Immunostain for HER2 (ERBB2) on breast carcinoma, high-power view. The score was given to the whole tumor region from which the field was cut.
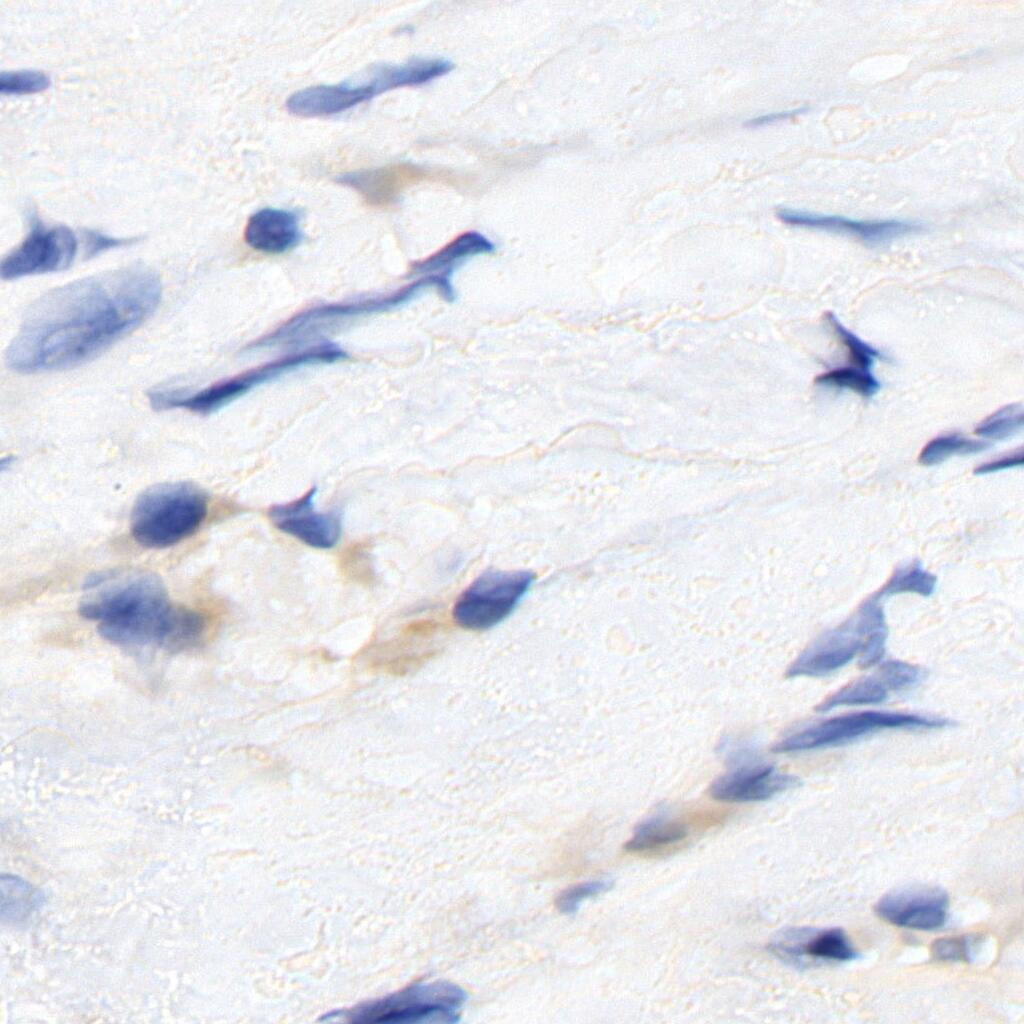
Region's HER2 IHC score: 0
Interpretation: negative